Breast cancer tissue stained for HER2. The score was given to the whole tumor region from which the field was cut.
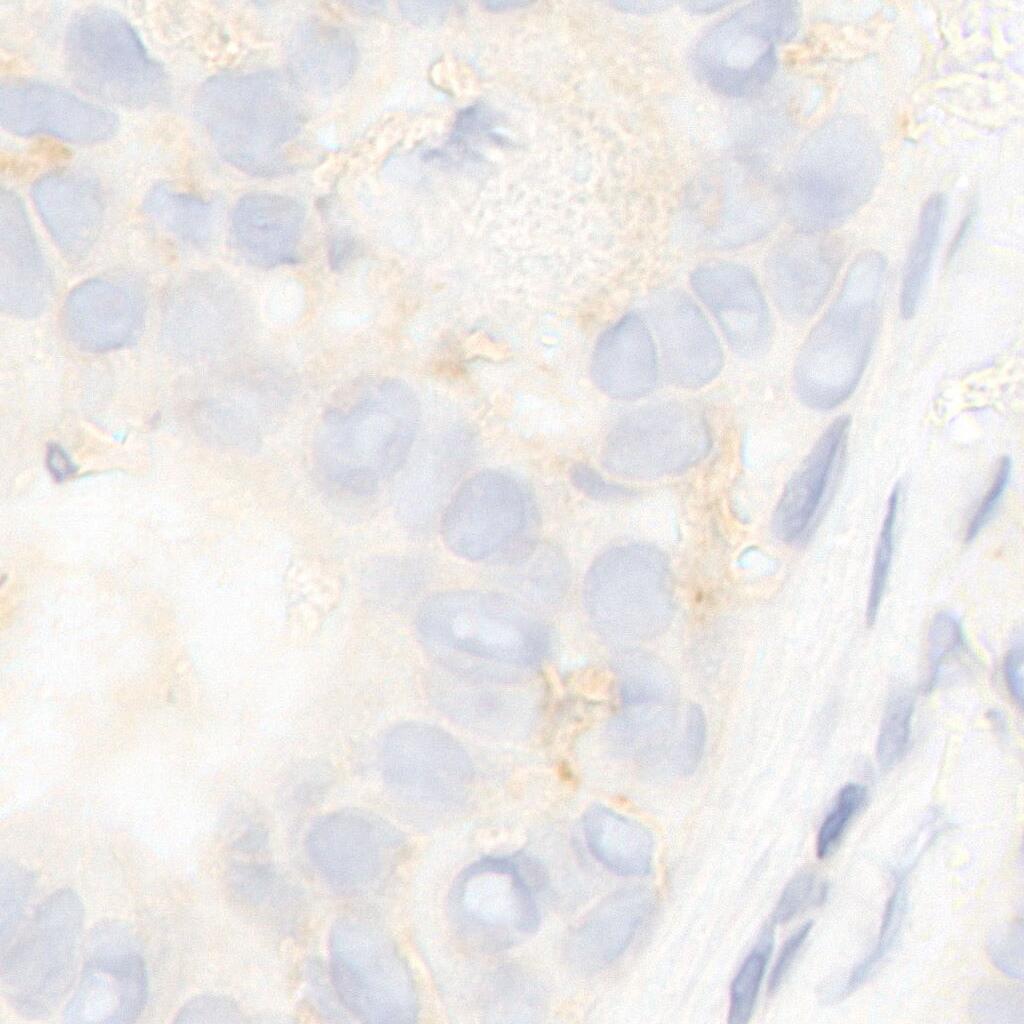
IHC score of the tumor region: 0
Interpretation: negative